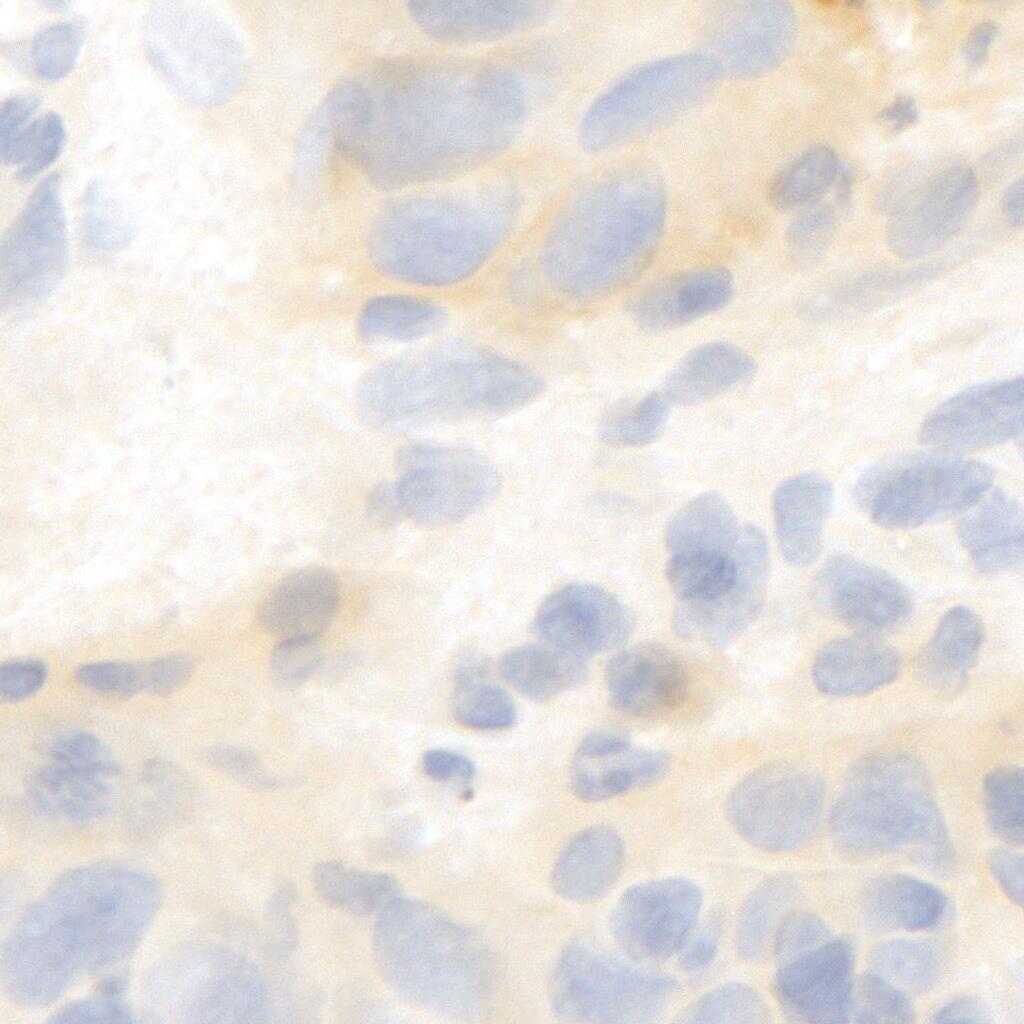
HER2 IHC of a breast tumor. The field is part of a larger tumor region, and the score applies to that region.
{"region_her2_ihc_score": "1+", "interpretation": "negative"}